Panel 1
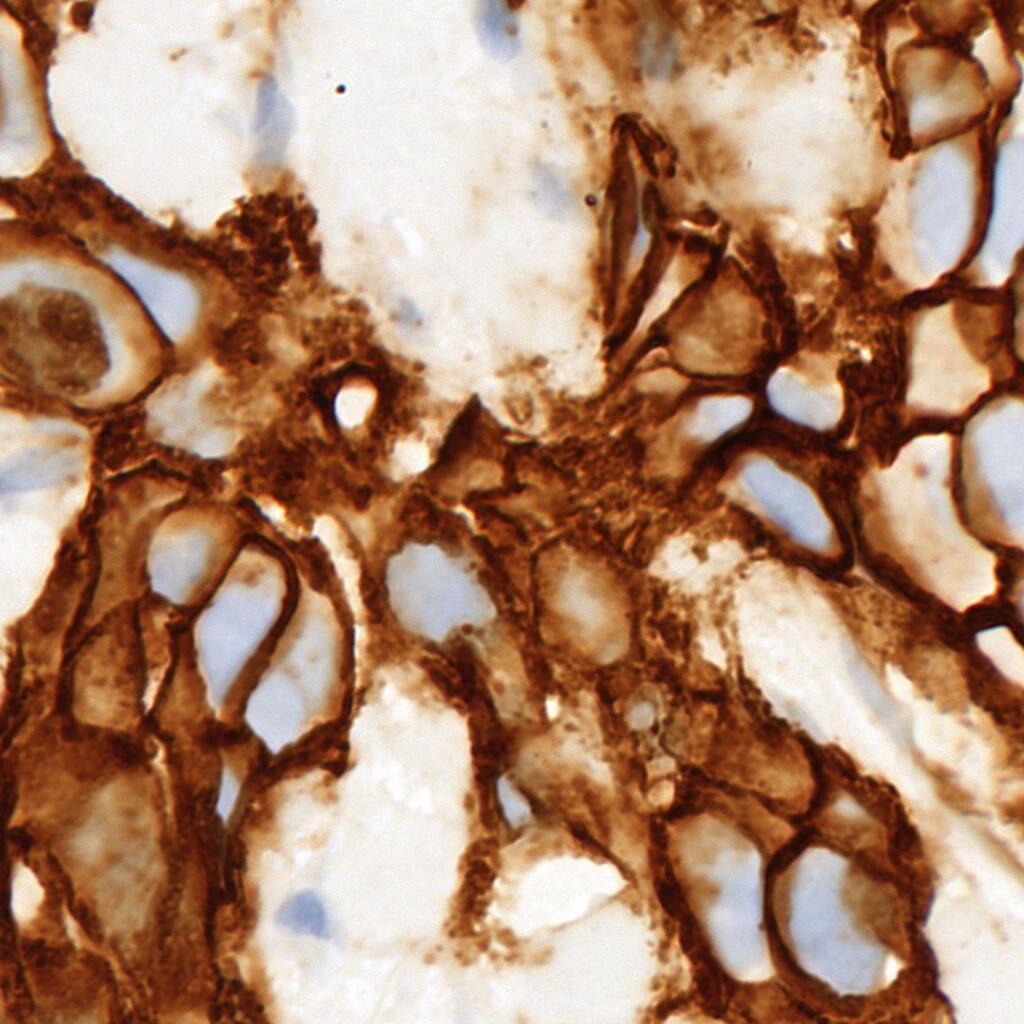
HER2 immunohistochemistry of breast cancer at high magnification.
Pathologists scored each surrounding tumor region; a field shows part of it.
IHC score of the tumor region: 3+
Interpretation: positive
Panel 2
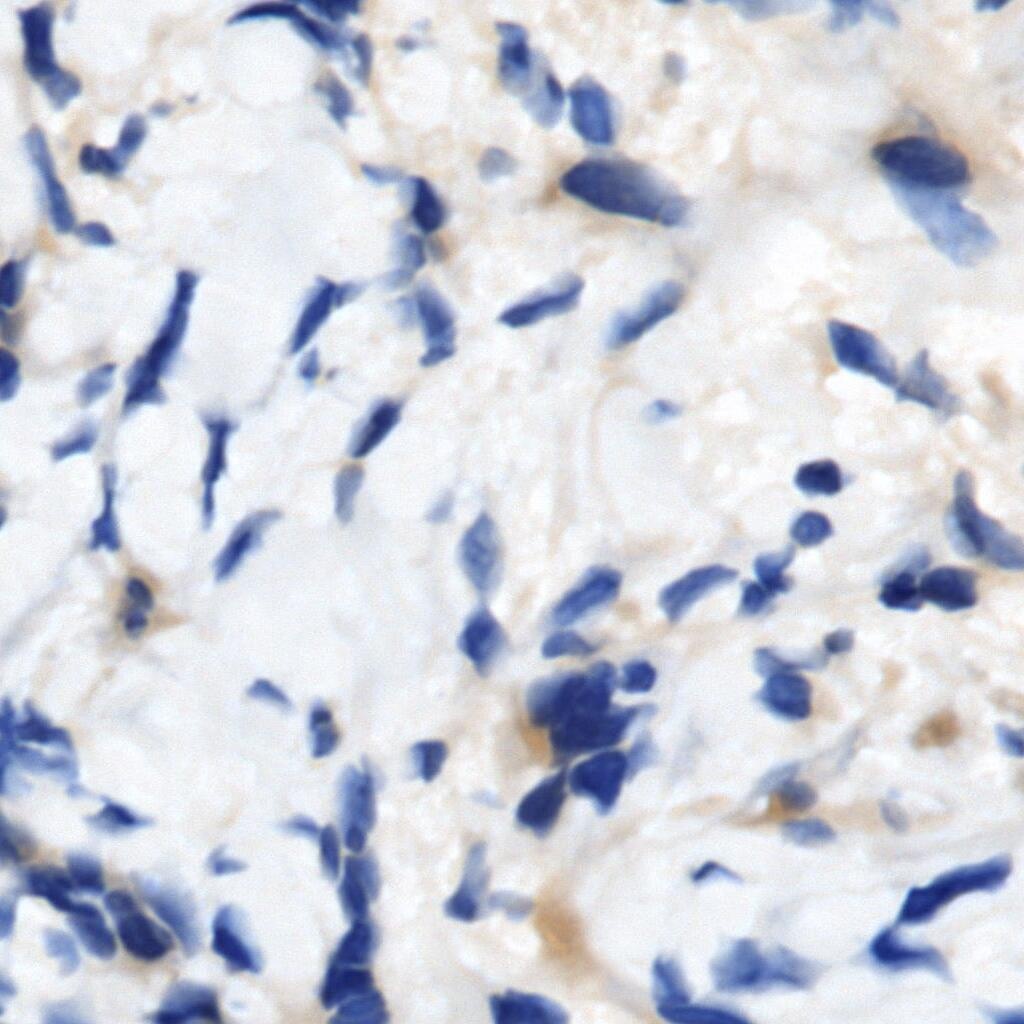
HER2 score of the region: 0
Interpretation: negative
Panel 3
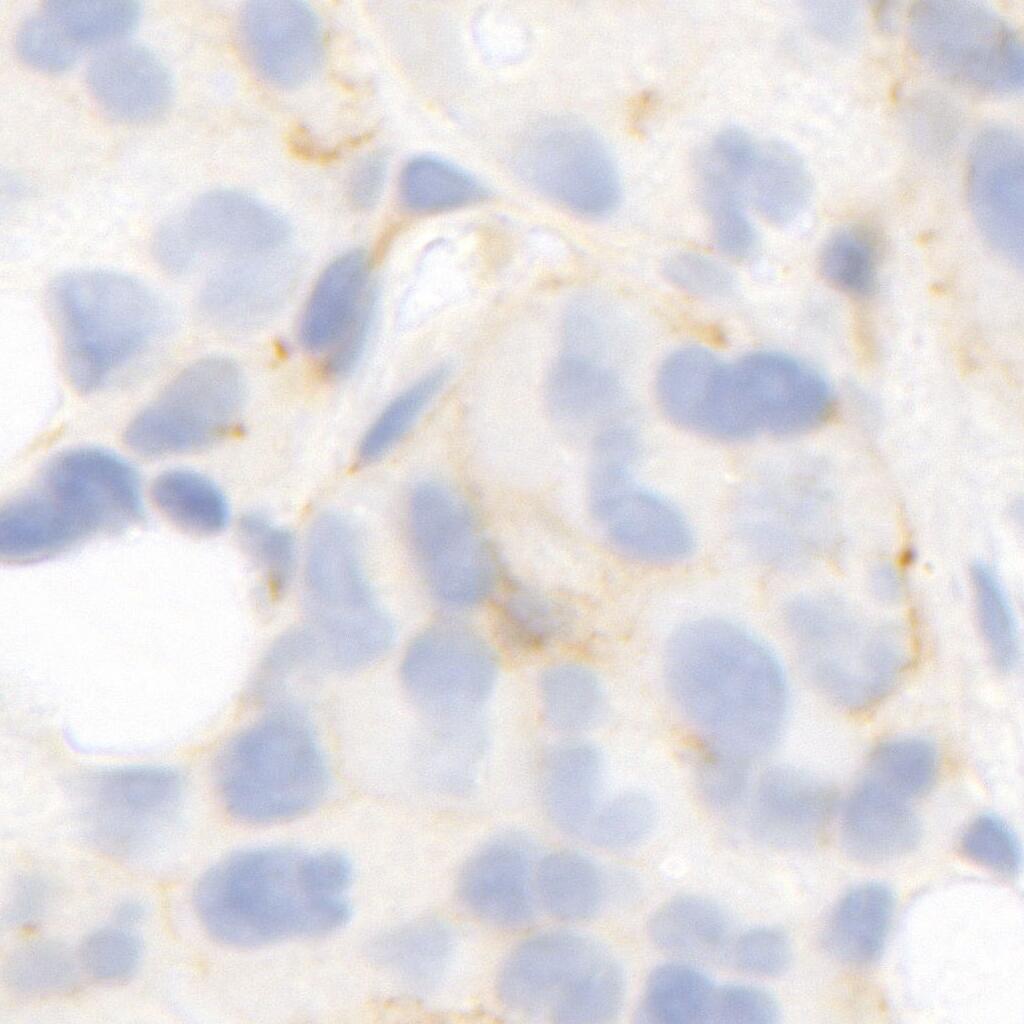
Region's HER2 IHC score: 1+
Interpretation: negative
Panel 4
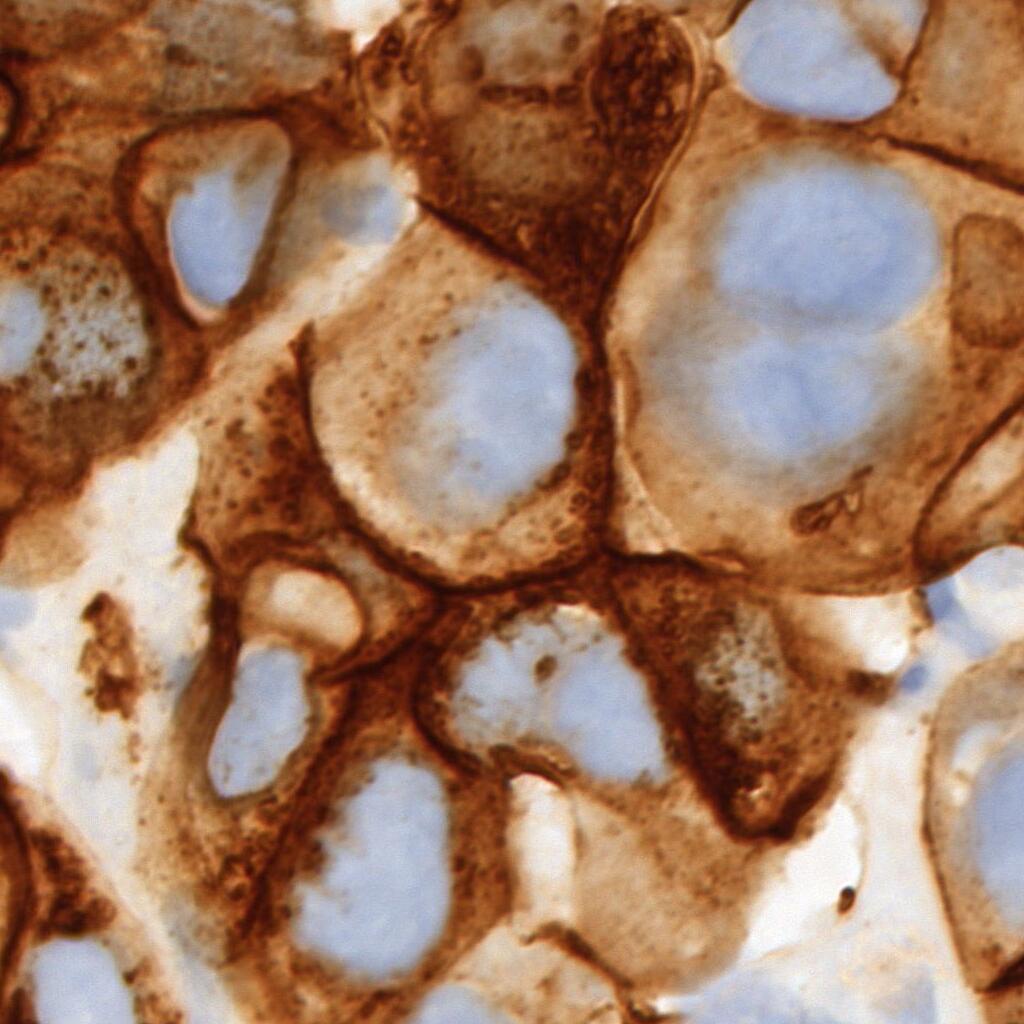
IHC score of the tumor region: 3+
Interpretation: positive